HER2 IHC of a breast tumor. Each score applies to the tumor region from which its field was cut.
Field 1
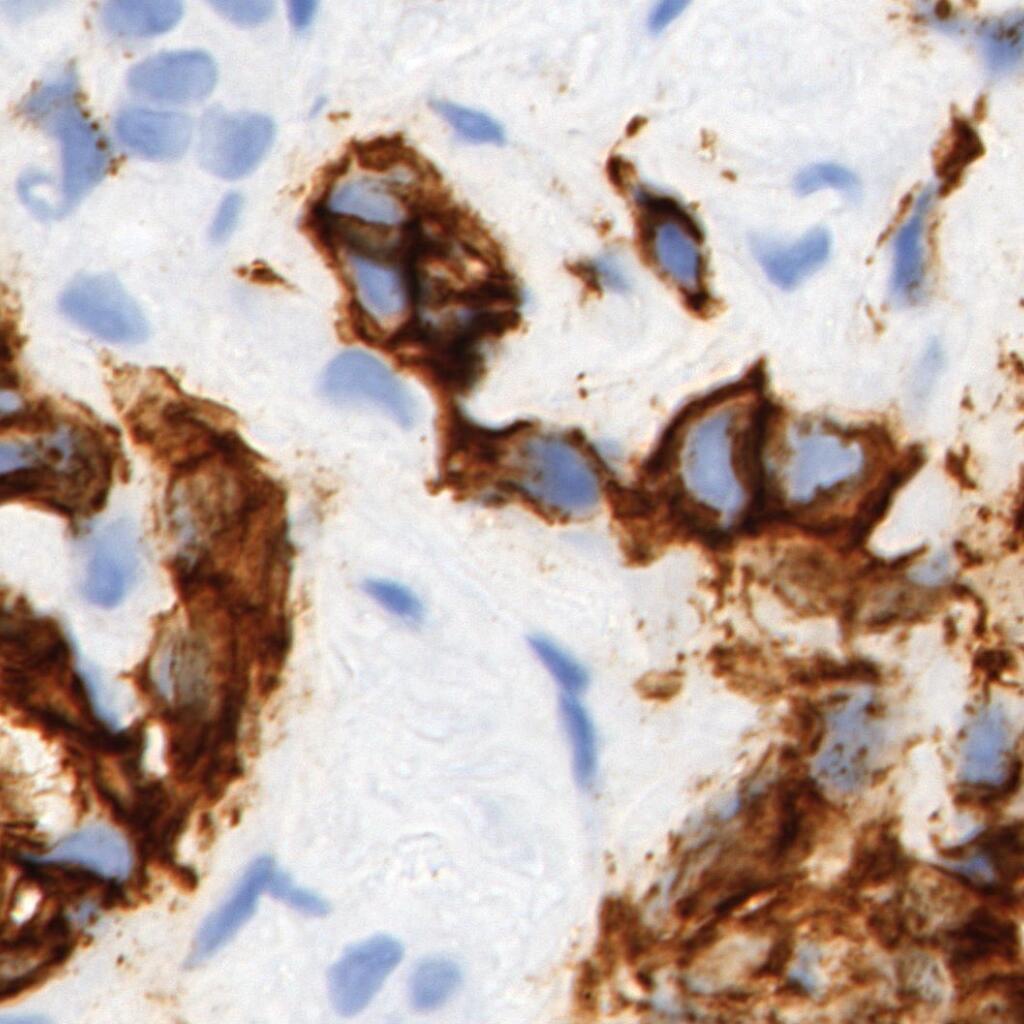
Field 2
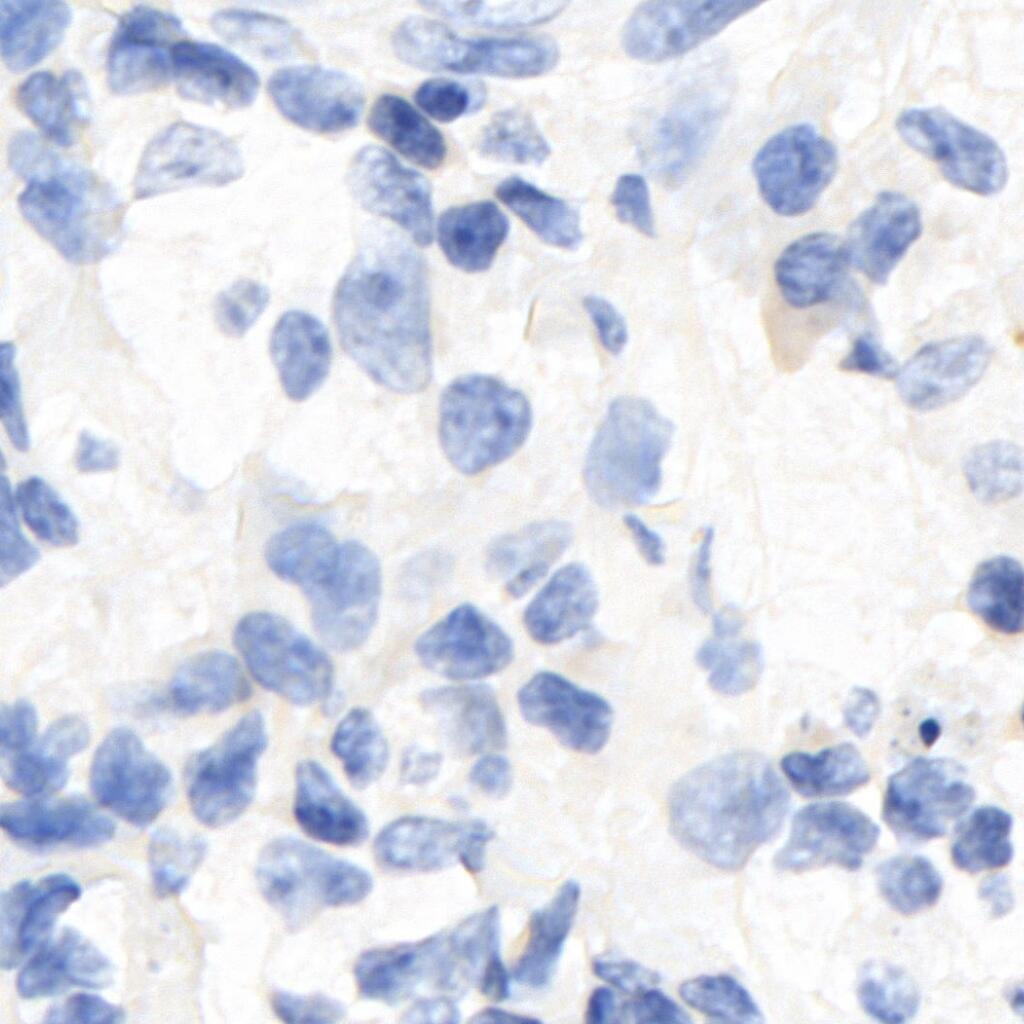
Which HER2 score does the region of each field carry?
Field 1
The region is positive for HER2 by immunohistochemistry (score 3+).
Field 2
HER2 score of the region: 0 (negative).